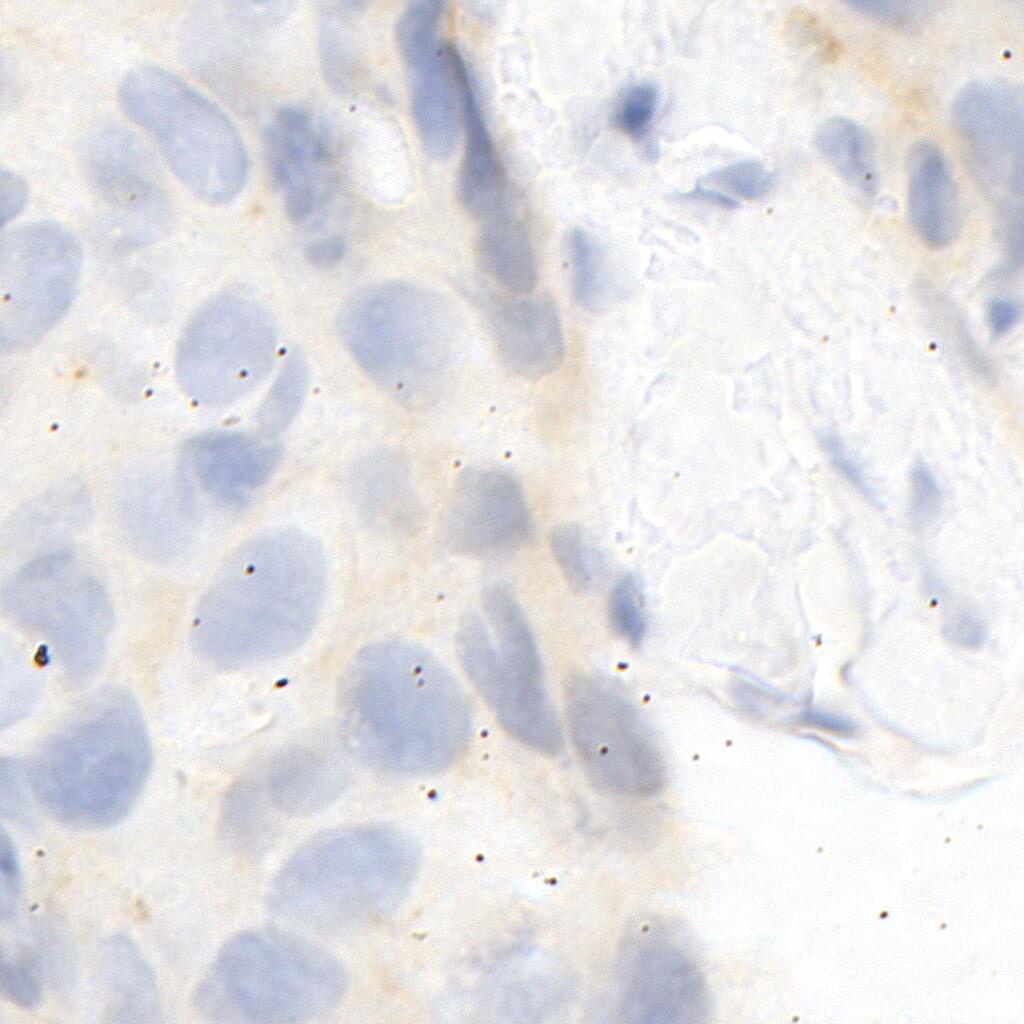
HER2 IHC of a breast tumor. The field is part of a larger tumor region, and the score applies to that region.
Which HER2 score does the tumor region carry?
The region is negative for HER2 by immunohistochemistry (score 0).